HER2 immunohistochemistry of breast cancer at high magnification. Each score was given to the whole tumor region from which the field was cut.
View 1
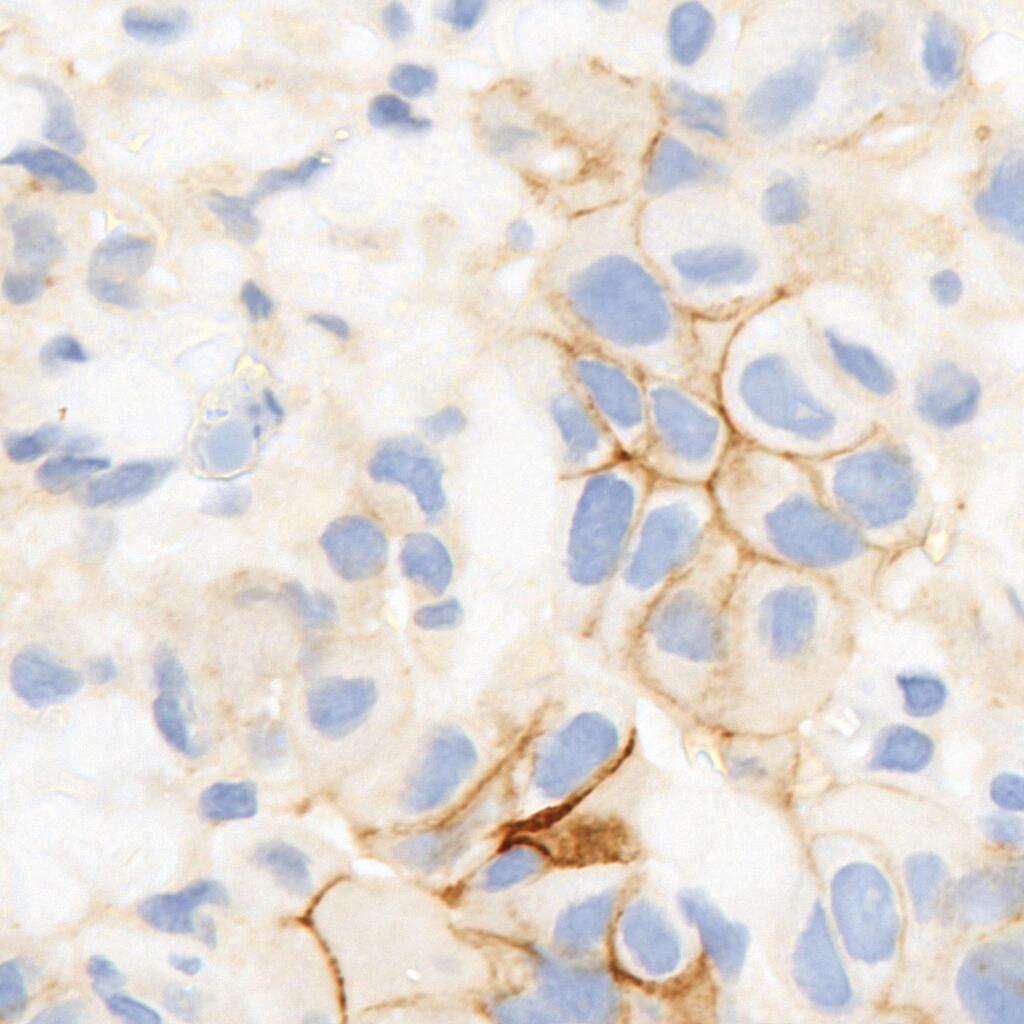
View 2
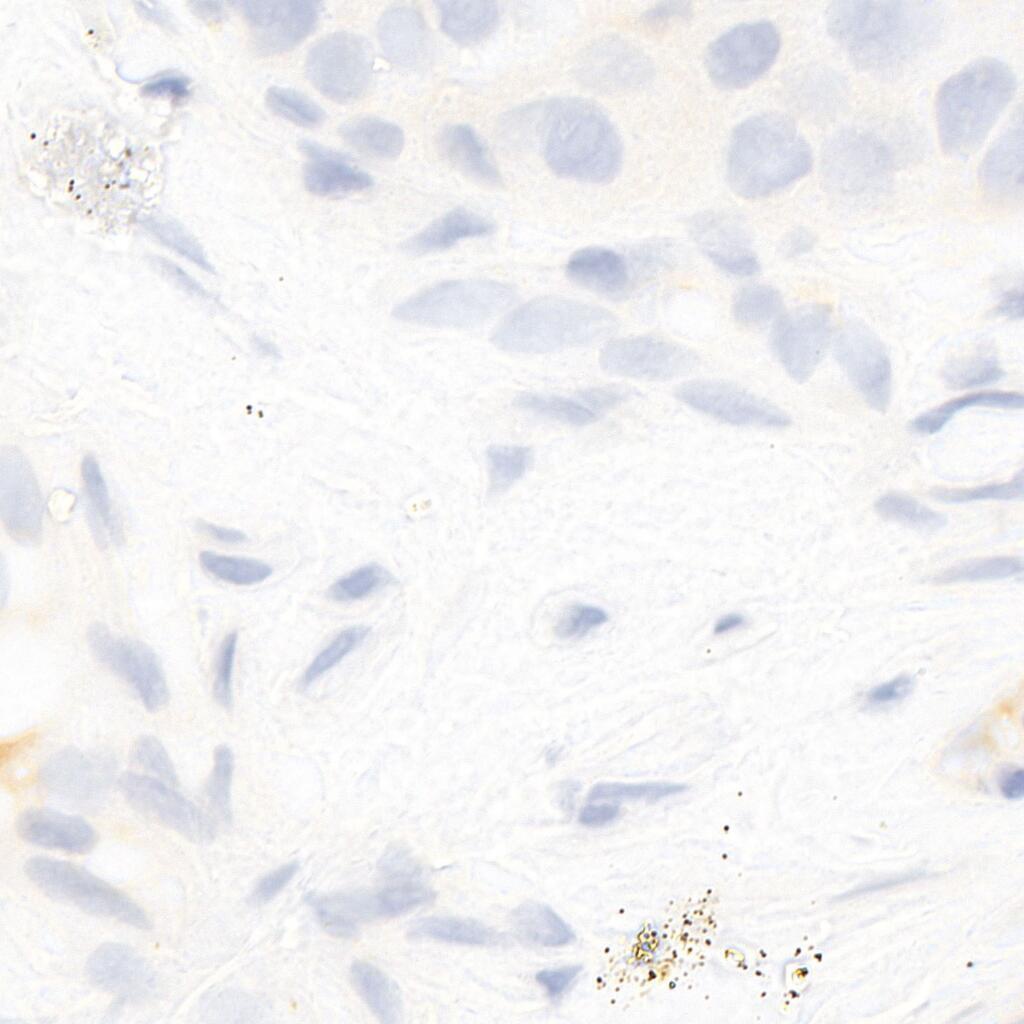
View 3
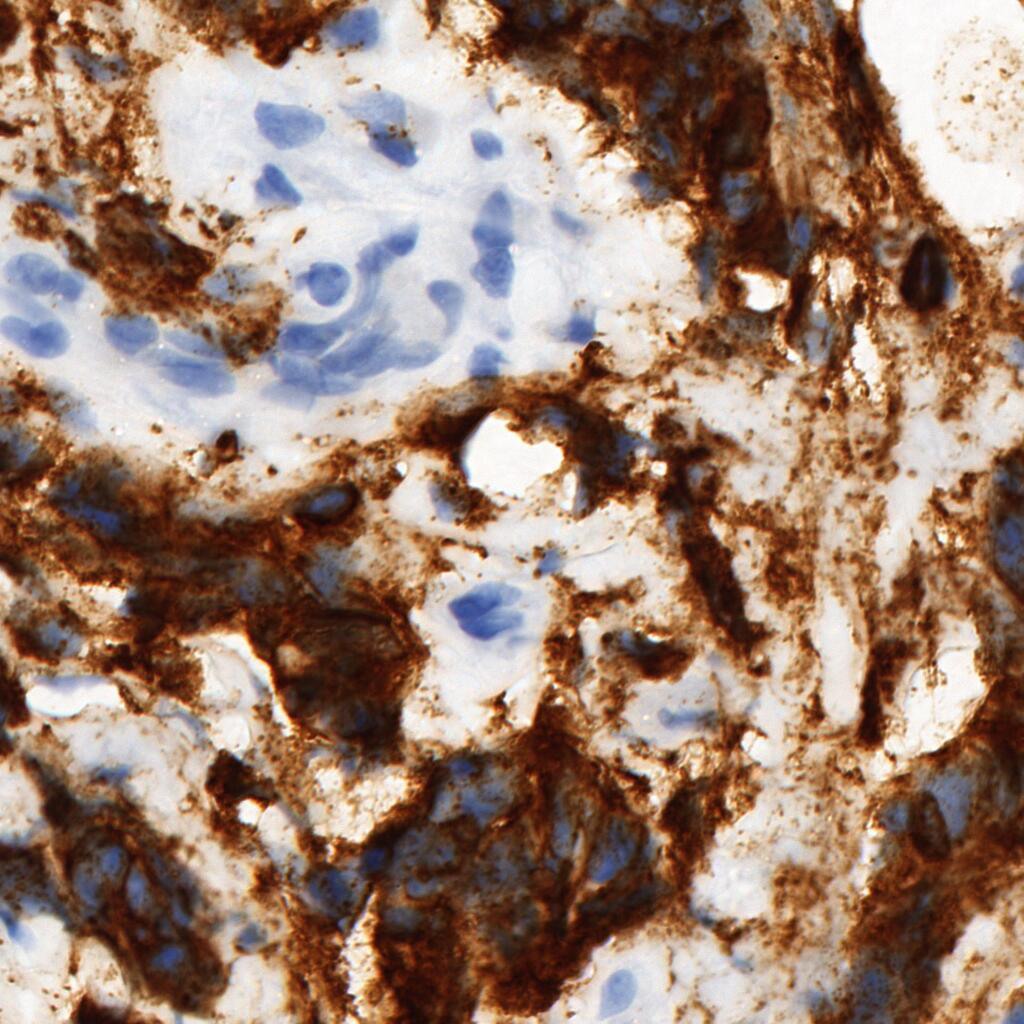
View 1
IHC score of the tumor region: 1+ (negative).
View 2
Region's HER2 IHC score: 0, negative.
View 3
The region is positive for HER2 by immunohistochemistry (score 3+).